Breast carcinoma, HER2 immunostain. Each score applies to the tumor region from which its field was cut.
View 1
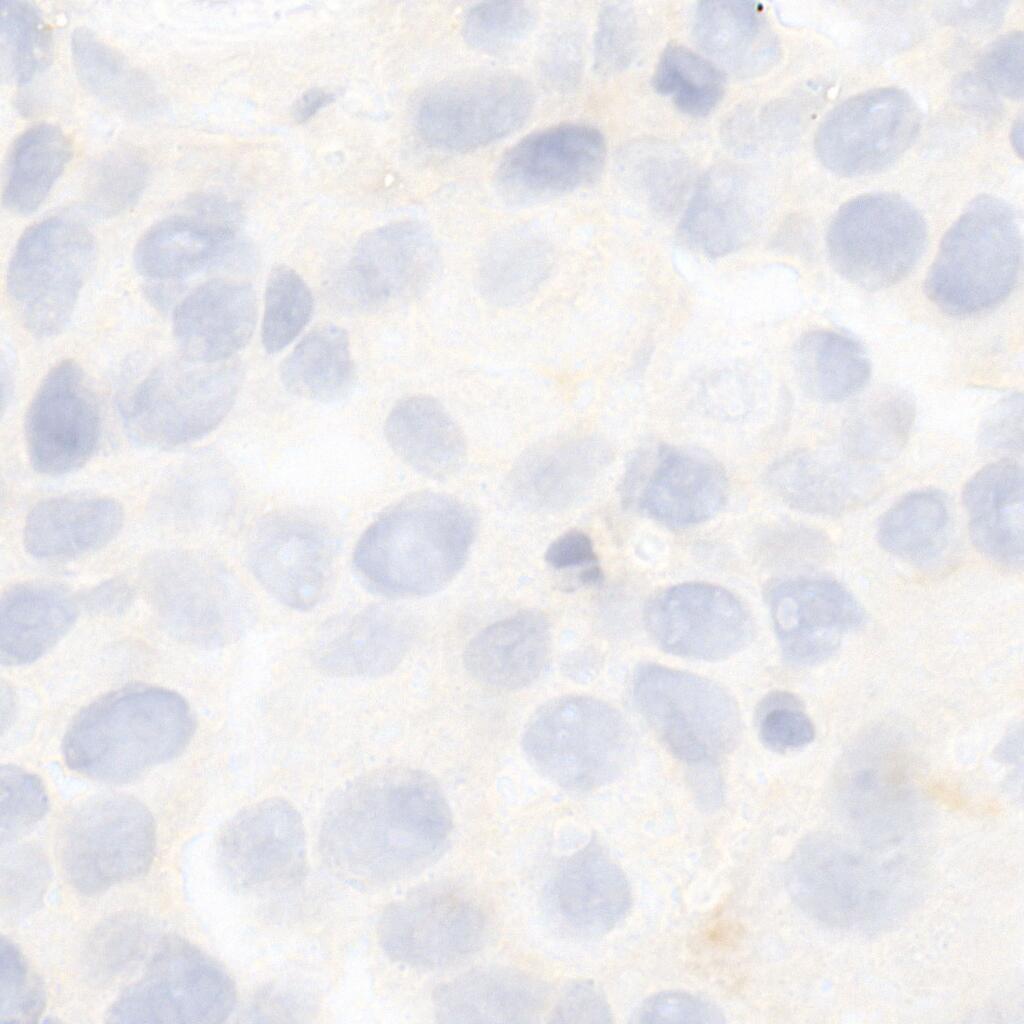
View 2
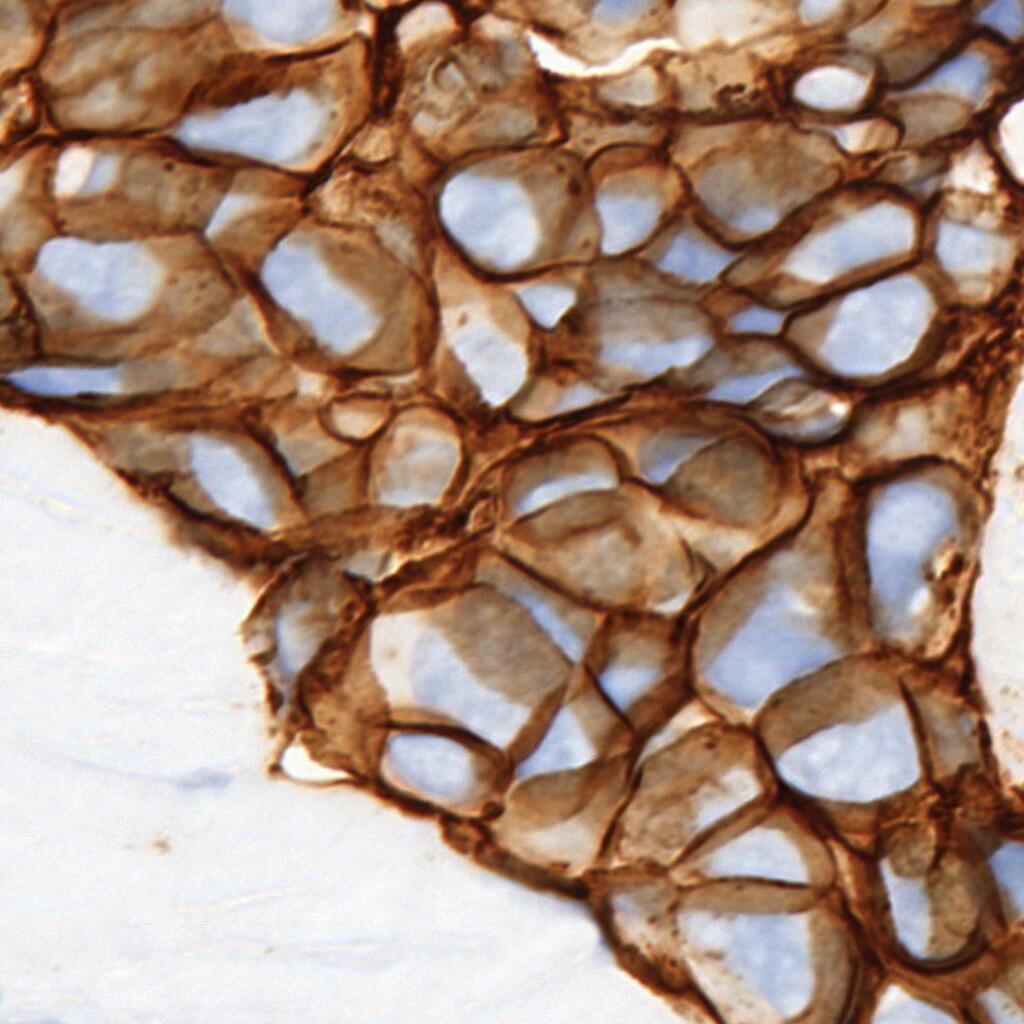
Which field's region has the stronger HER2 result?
The region of View 2 (3+) scores higher than the region of View 1 (0).
View 1: negative.
View 2: positive.